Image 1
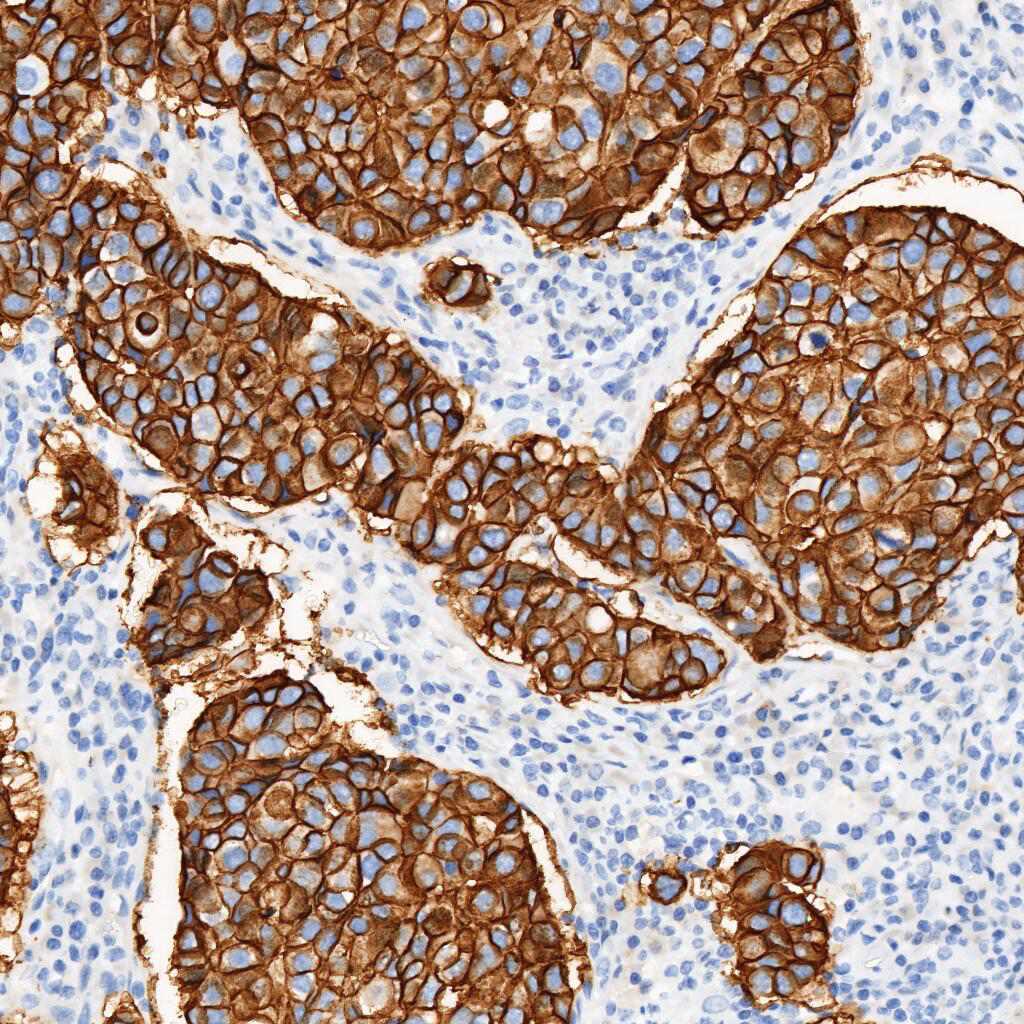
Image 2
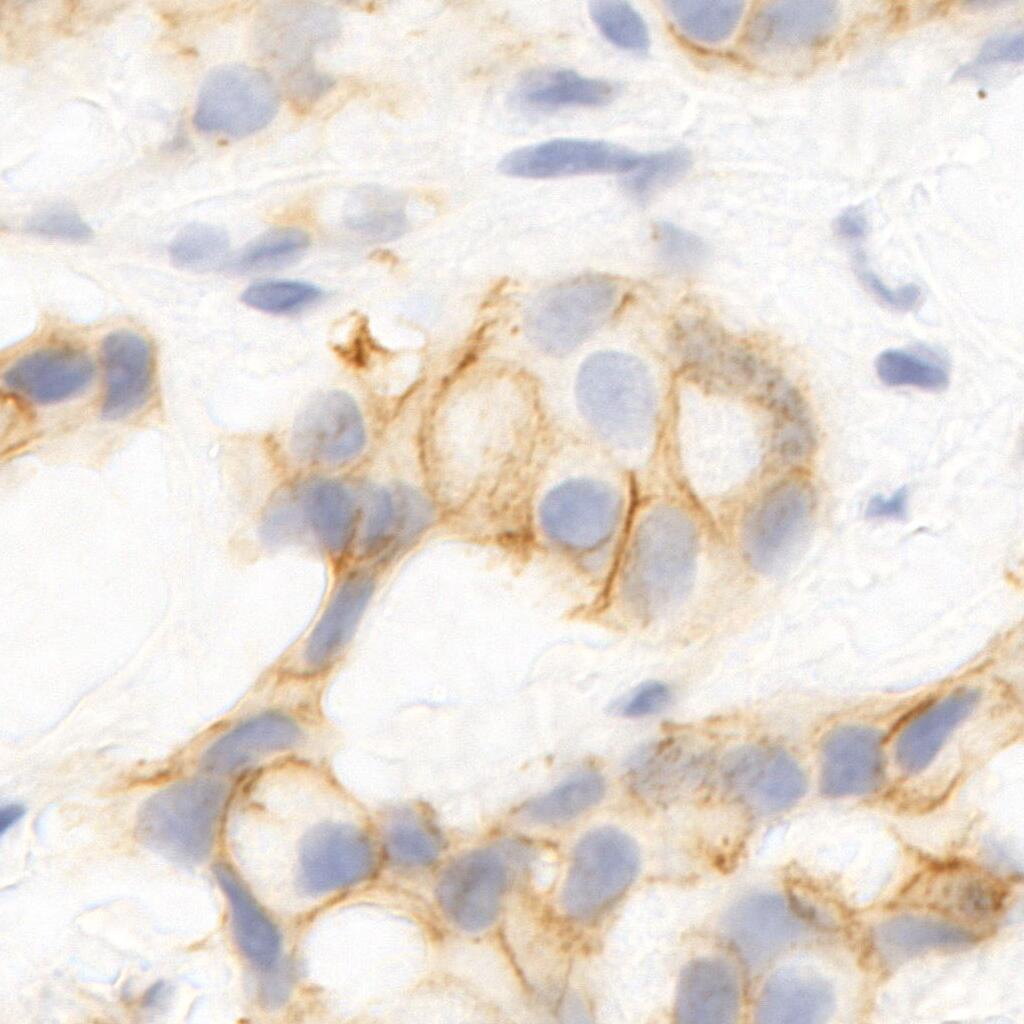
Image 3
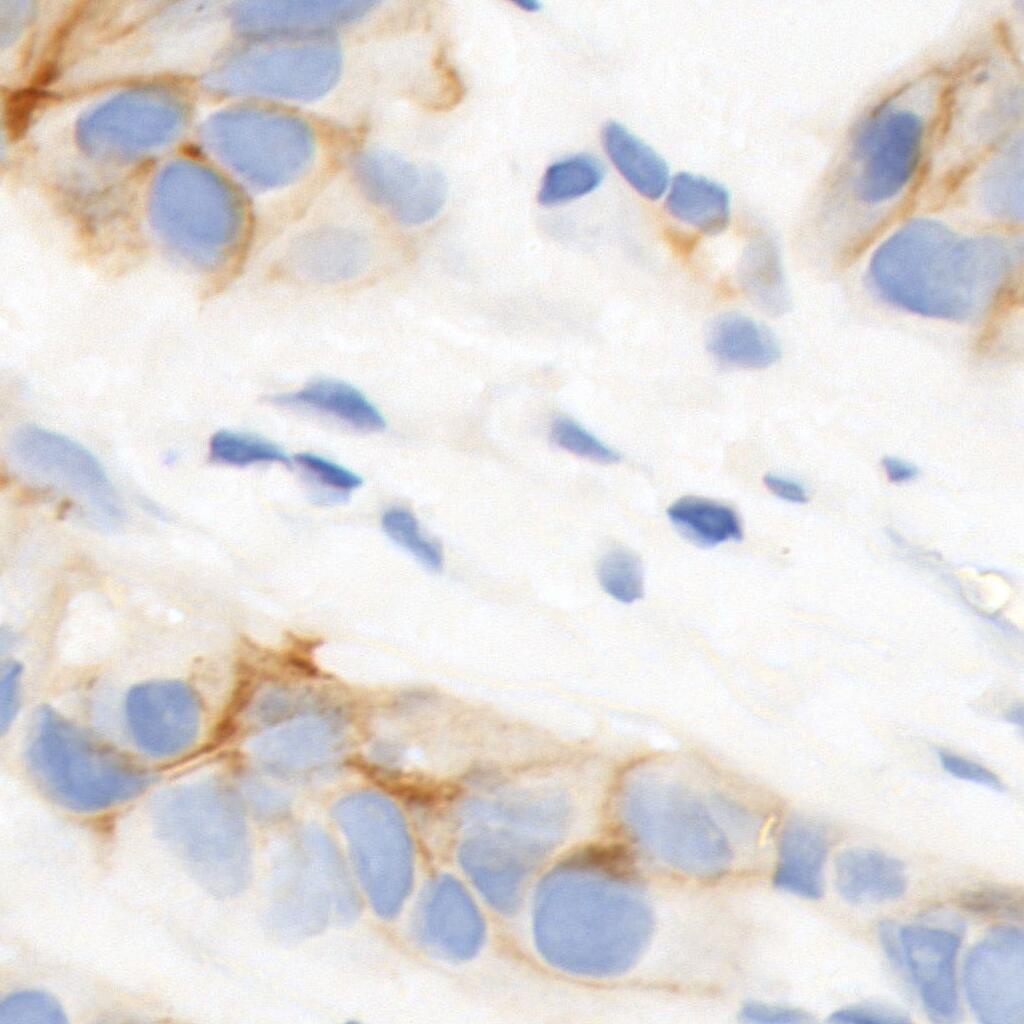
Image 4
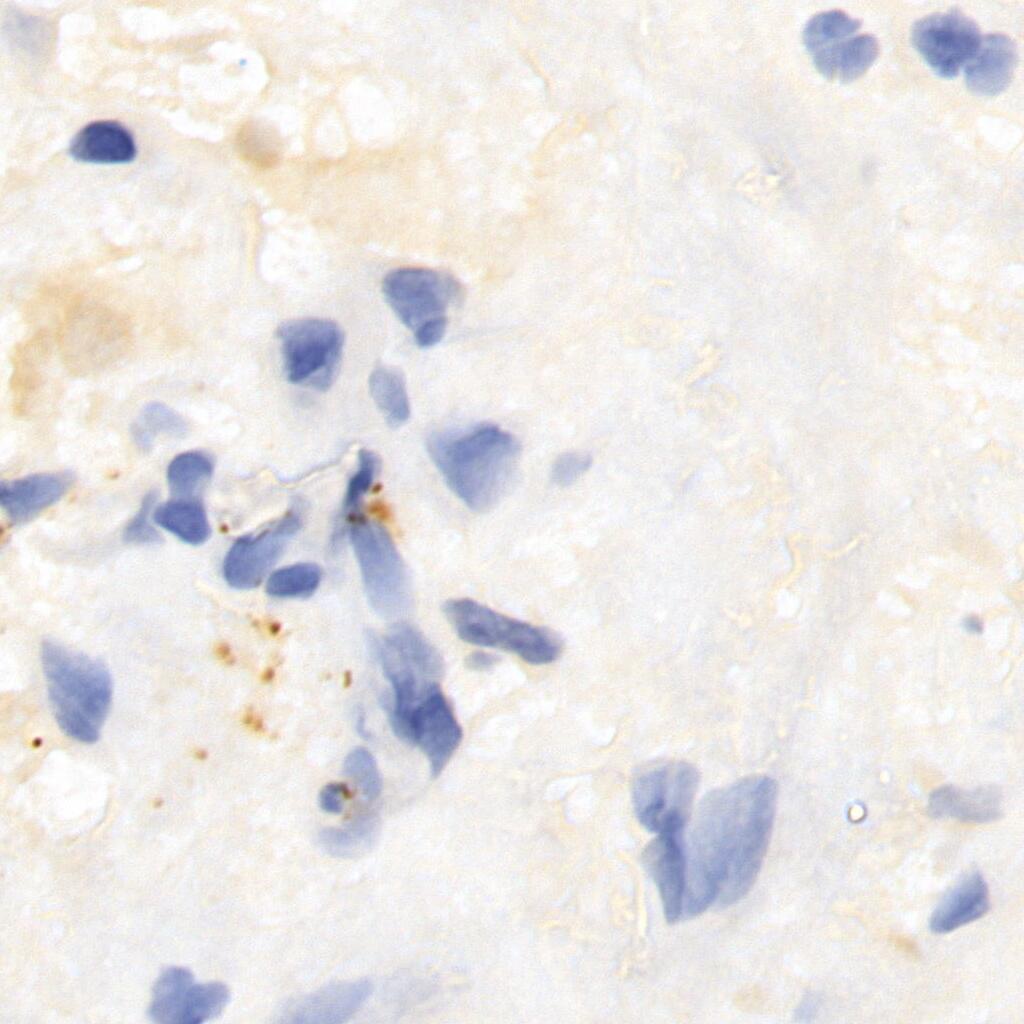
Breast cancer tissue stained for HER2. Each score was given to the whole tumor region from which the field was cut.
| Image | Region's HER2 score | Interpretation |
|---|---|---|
| 1 | 3+ | positive |
| 2 | 1+ | negative |
| 3 | 1+ | negative |
| 4 | 0 | negative |